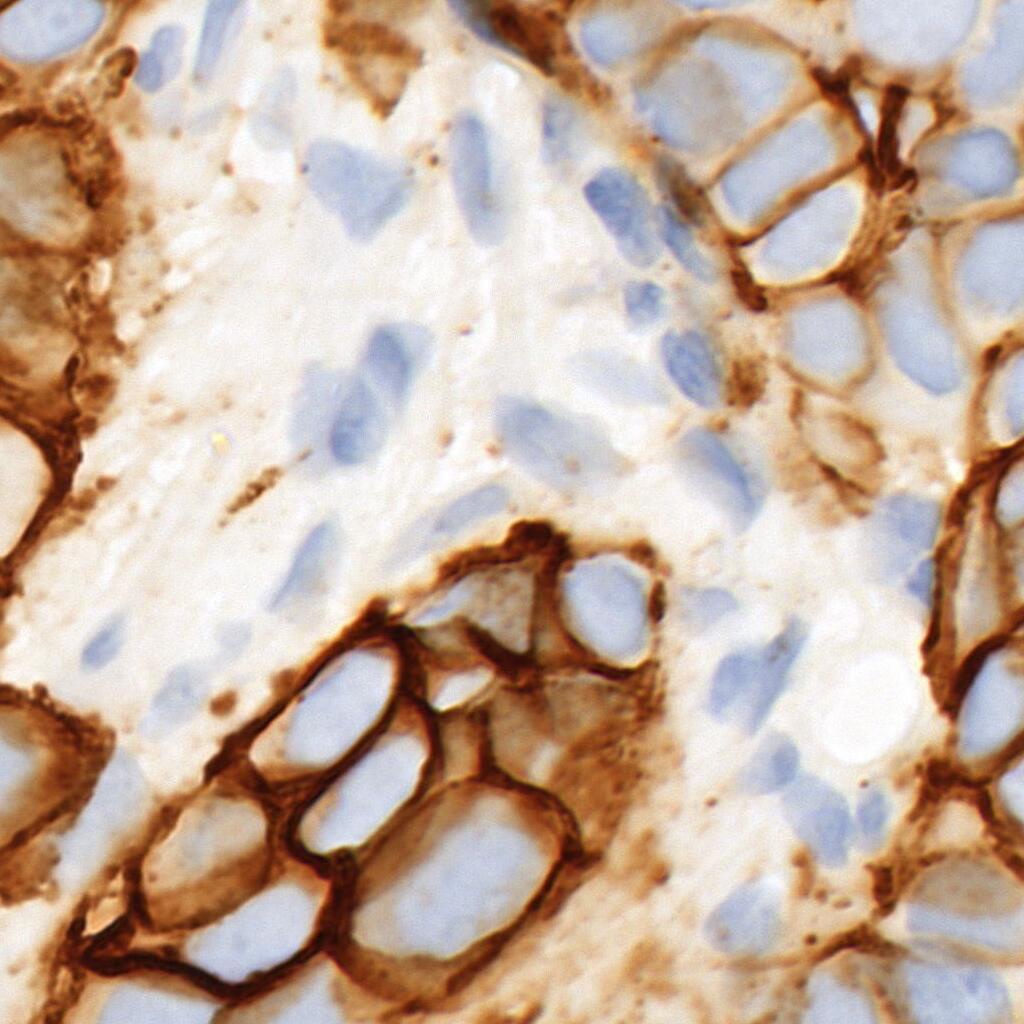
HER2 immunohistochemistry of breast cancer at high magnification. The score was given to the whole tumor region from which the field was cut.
Region's HER2 IHC score: 3+, positive.